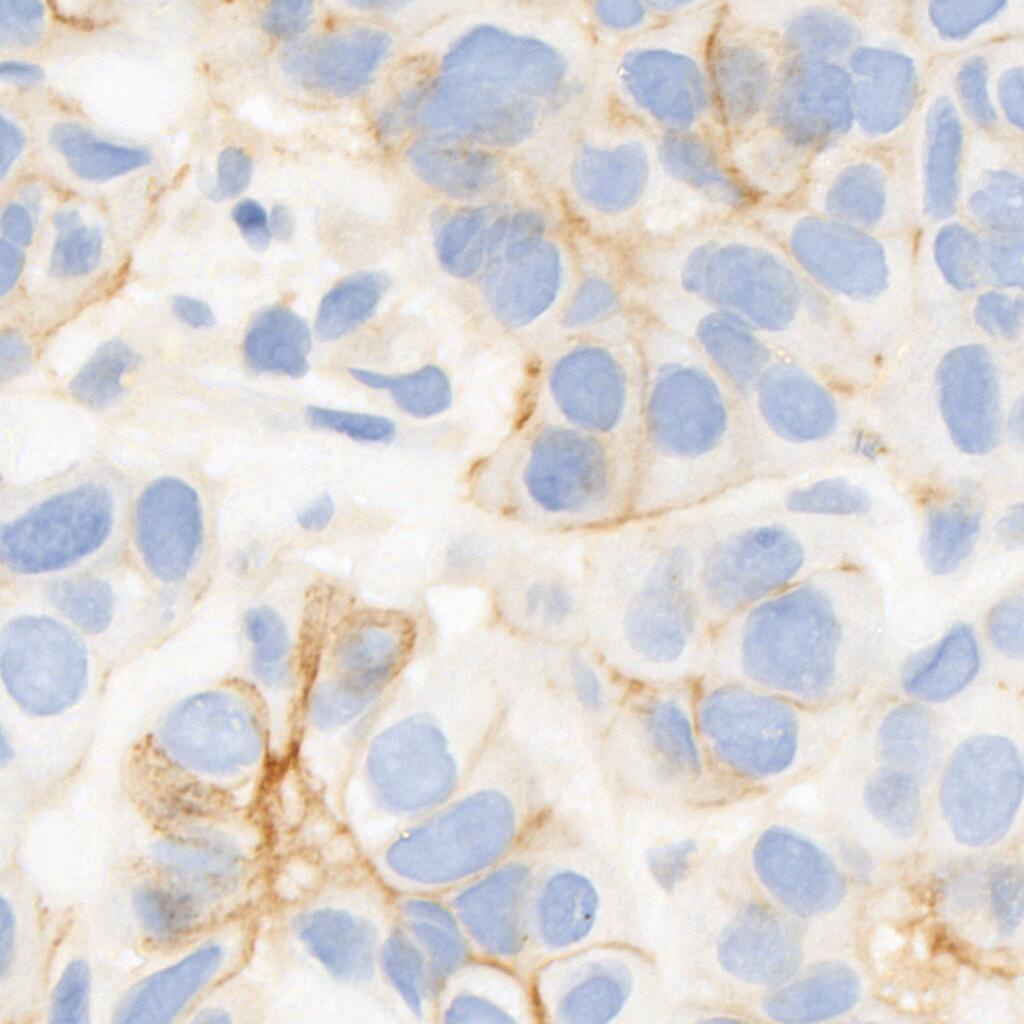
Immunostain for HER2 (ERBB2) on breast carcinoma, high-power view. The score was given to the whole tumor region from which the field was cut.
Region's HER2 IHC score: 1+
Interpretation: negative